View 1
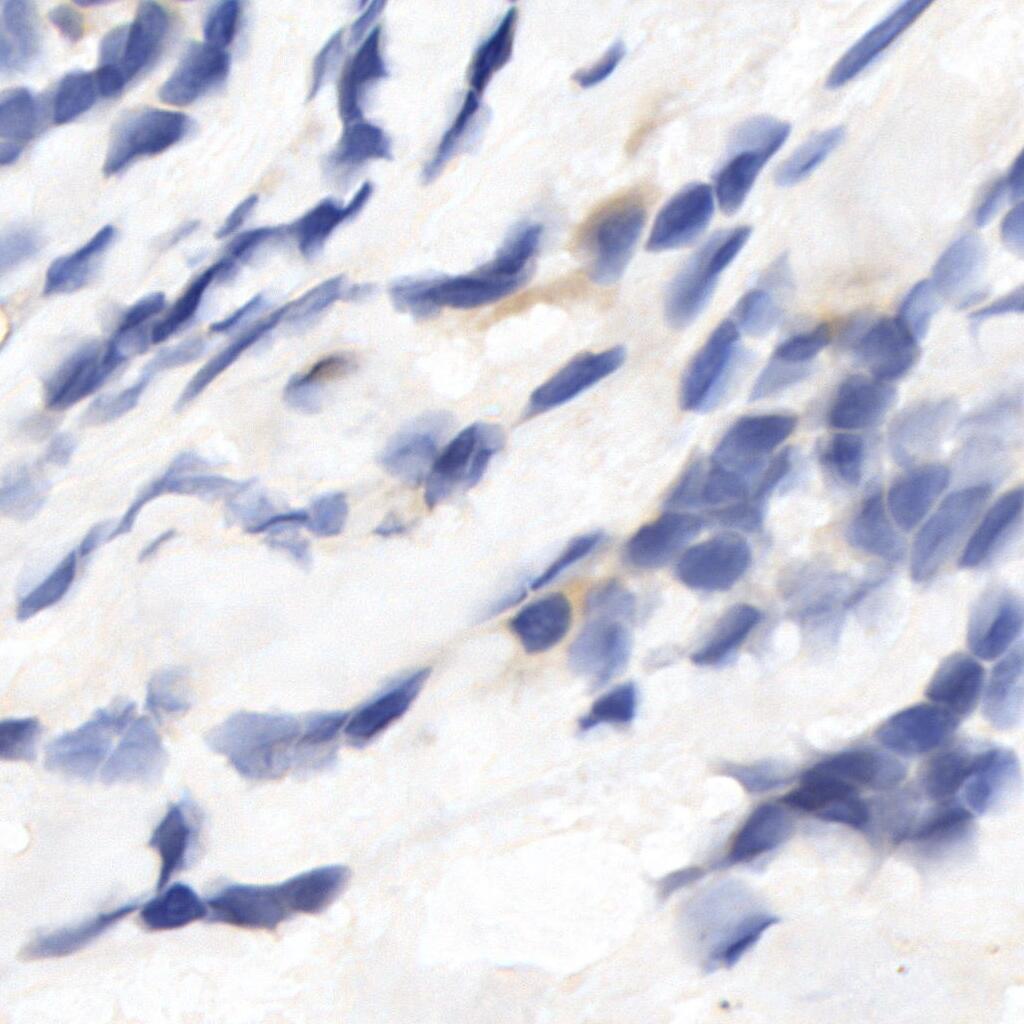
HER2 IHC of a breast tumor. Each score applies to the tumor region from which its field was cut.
{"region_her2_ihc_score": "0", "interpretation": "negative"}
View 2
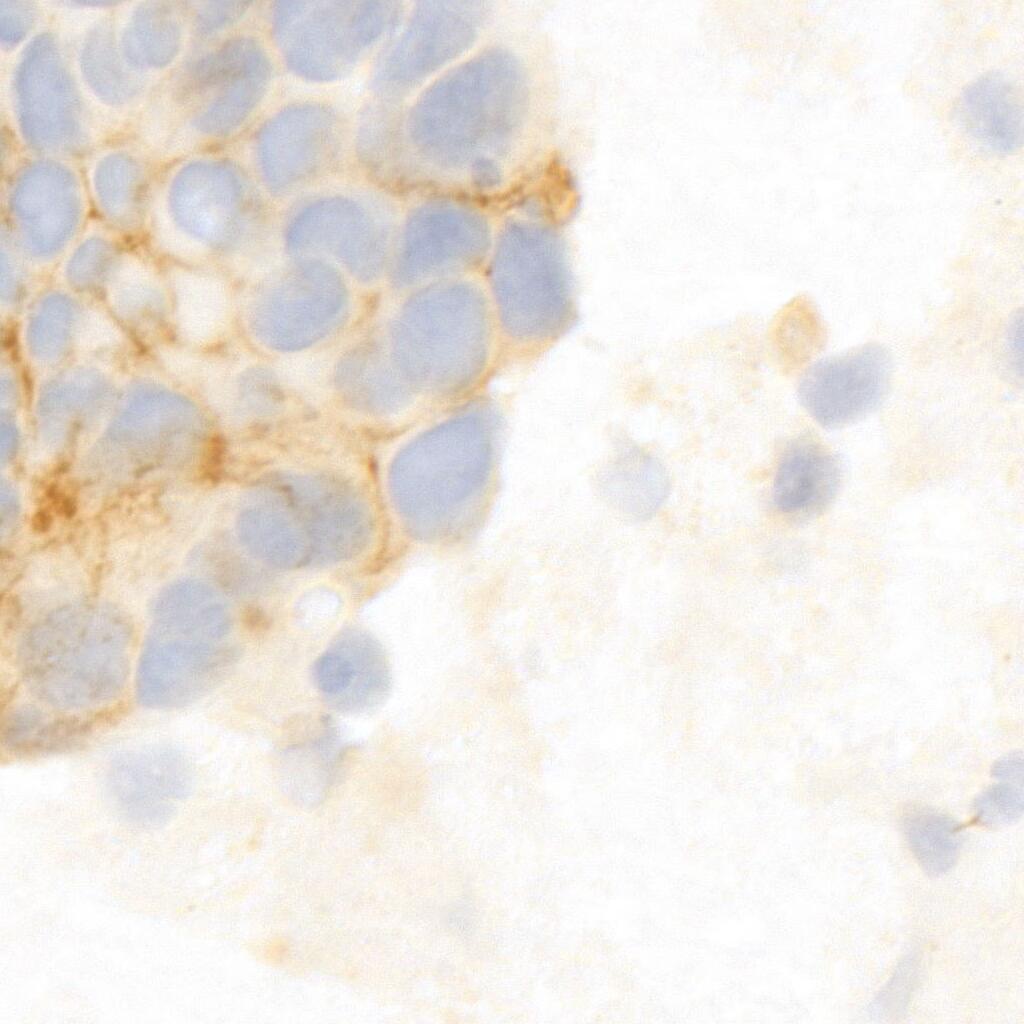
{"region_her2_score": "1+", "interpretation": "negative"}
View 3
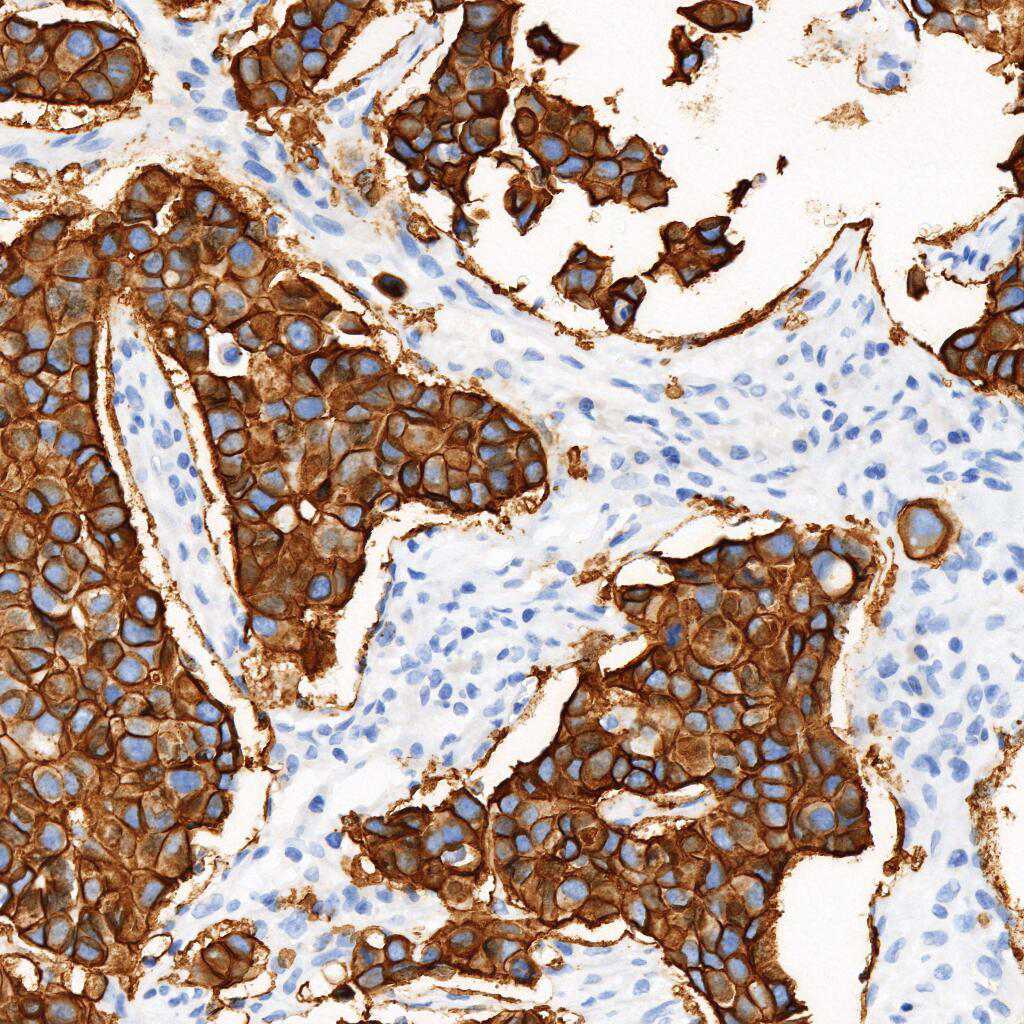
{"region_her2_score": "3+", "interpretation": "positive"}